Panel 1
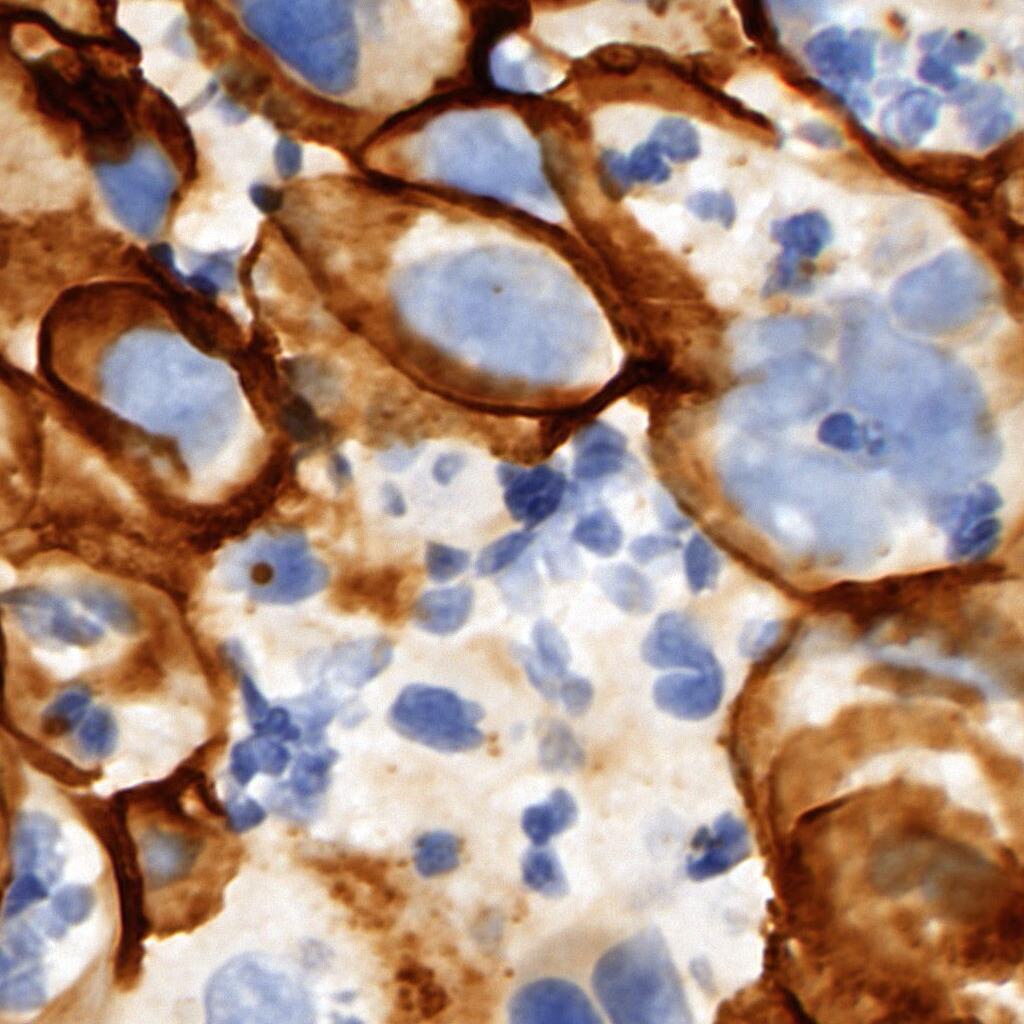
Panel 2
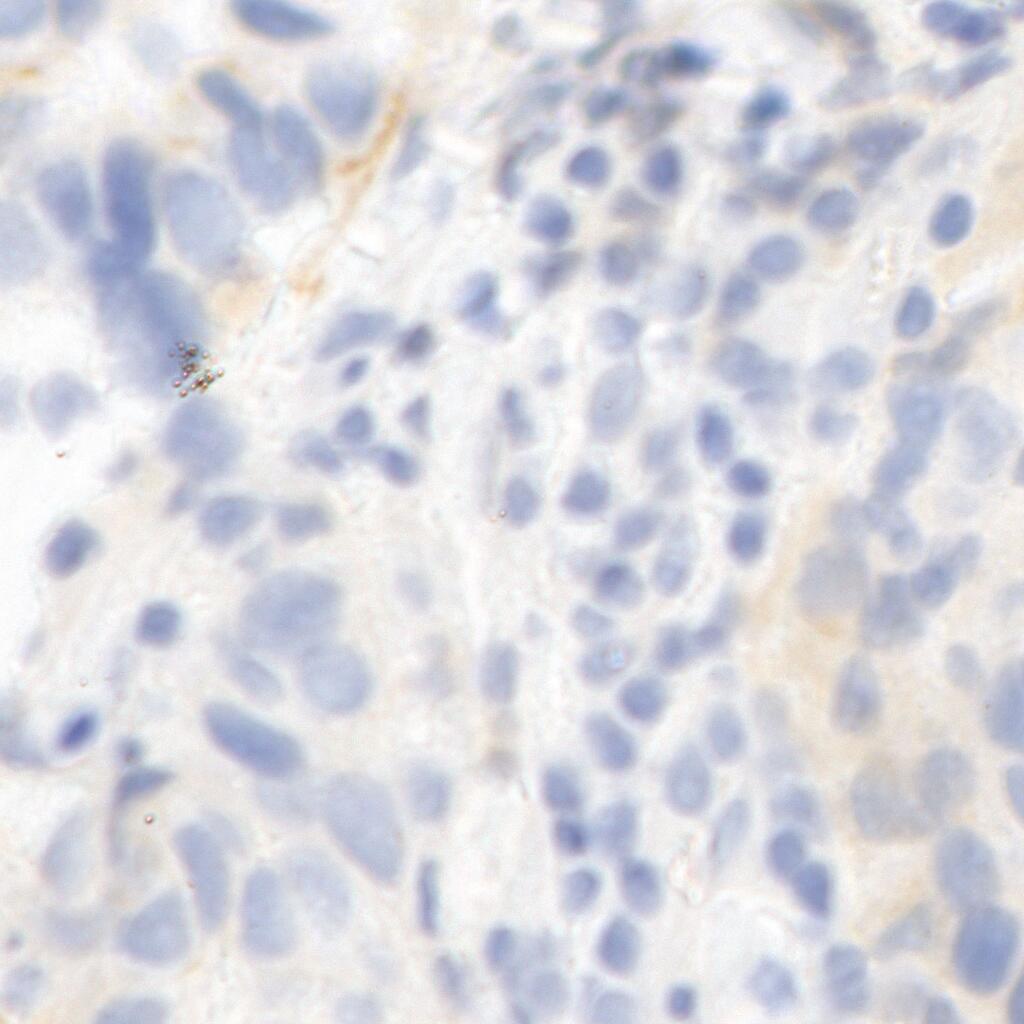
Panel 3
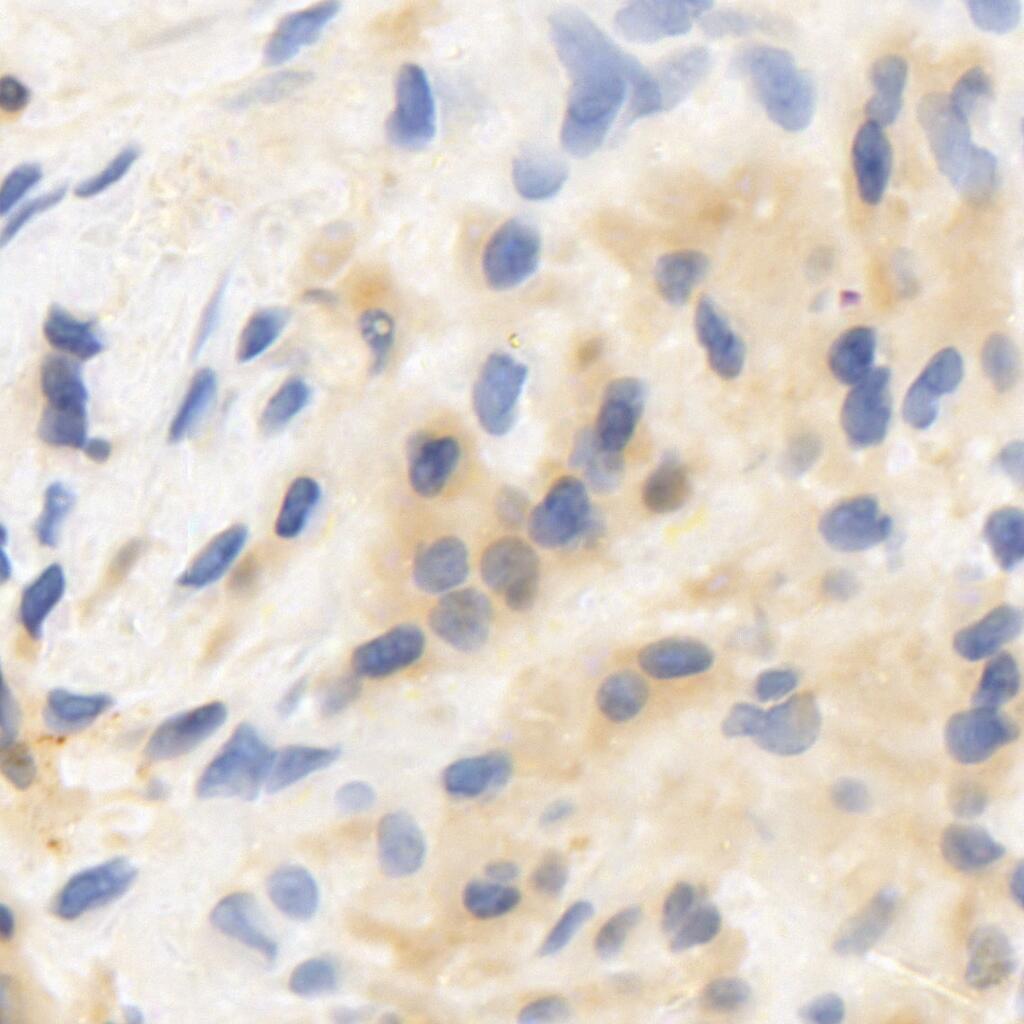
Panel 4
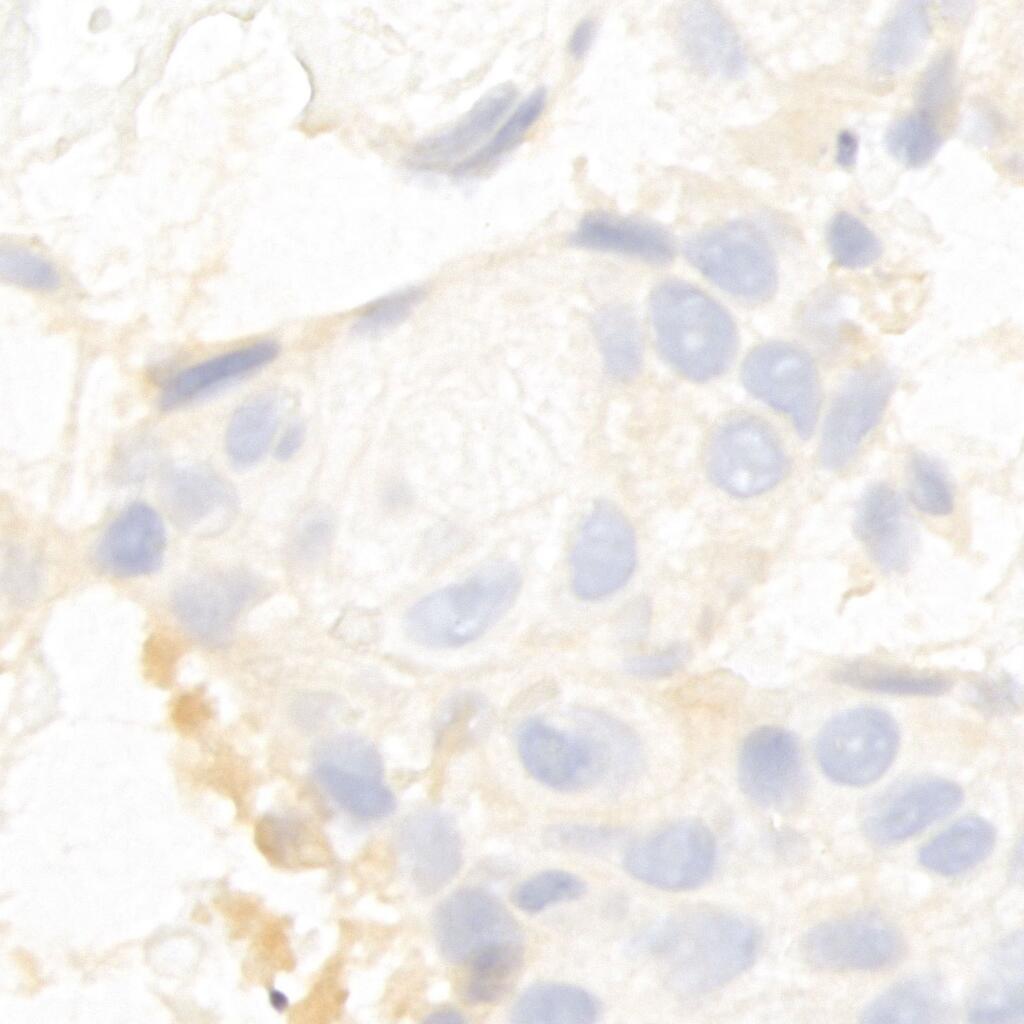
HER2 IHC of a breast tumor.
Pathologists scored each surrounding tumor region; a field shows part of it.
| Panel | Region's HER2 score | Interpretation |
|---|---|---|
| 1 | 3+ | positive |
| 2 | 0 | negative |
| 3 | 1+ | negative |
| 4 | 0 | negative |